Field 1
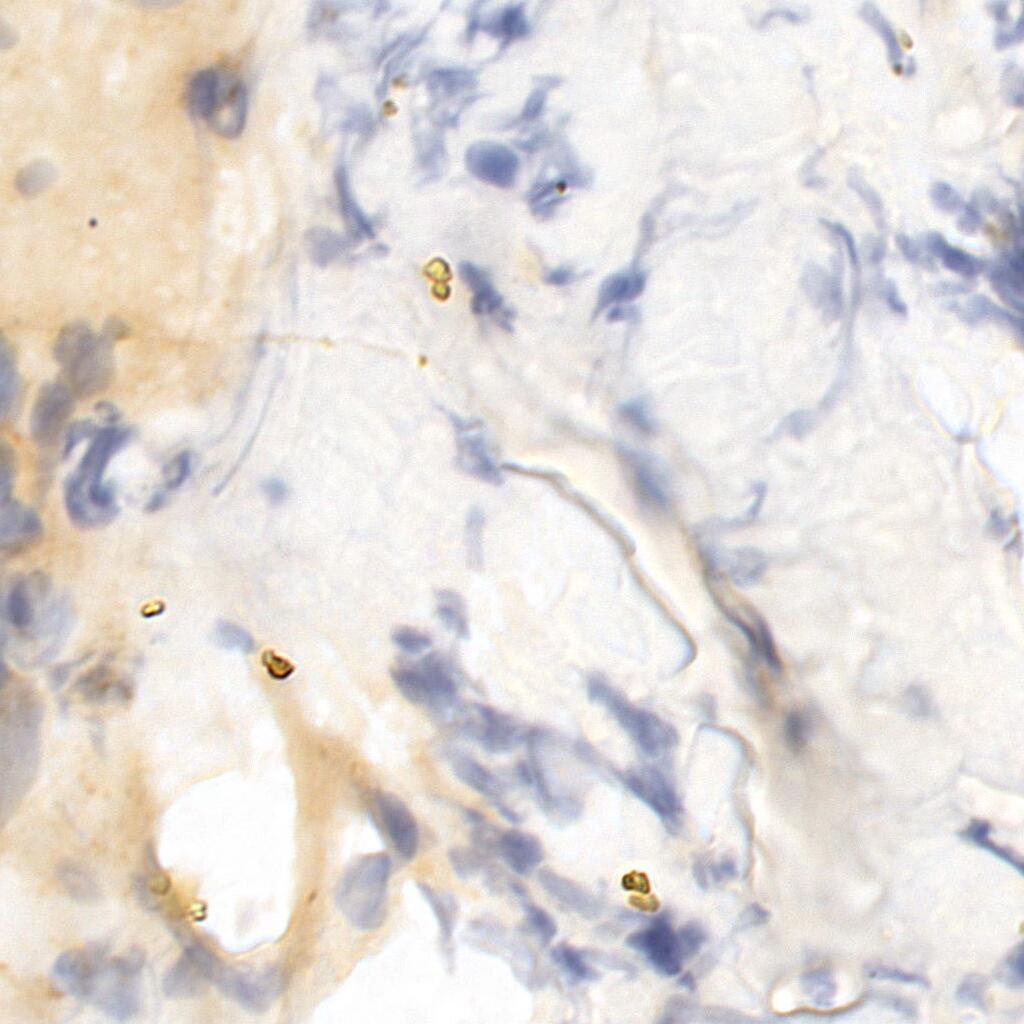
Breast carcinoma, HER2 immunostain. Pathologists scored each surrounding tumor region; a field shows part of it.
IHC score of the tumor region: 1+
Interpretation: negative
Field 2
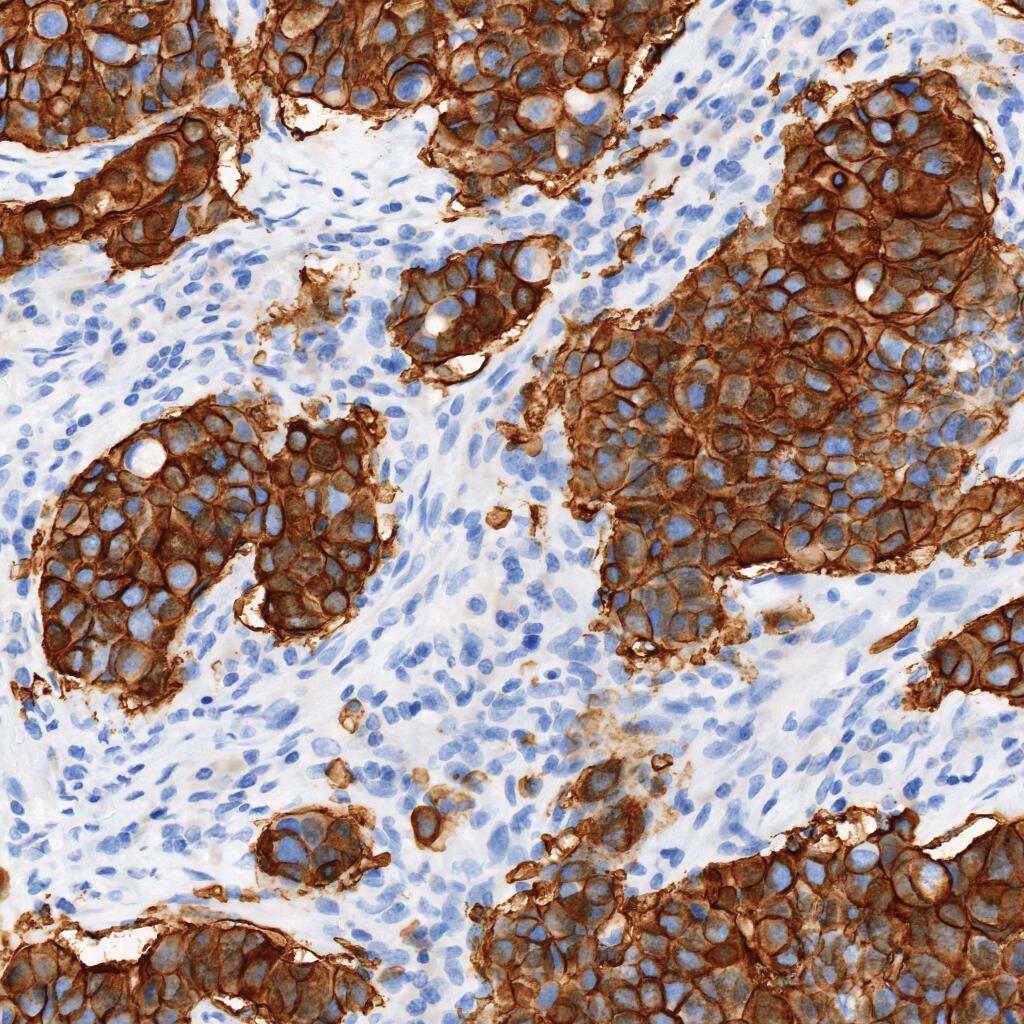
IHC score of the tumor region: 3+
Interpretation: positive
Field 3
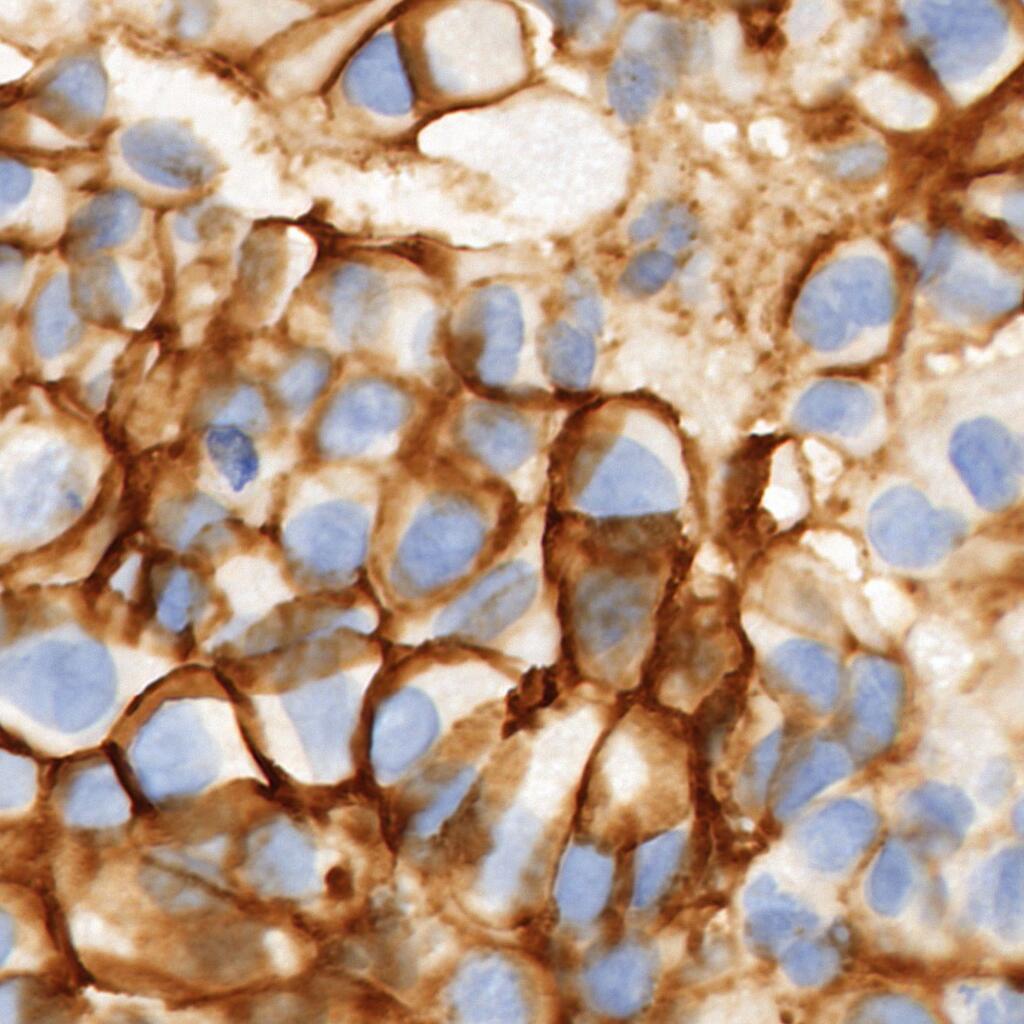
HER2 score of the region: 3+
Interpretation: positive